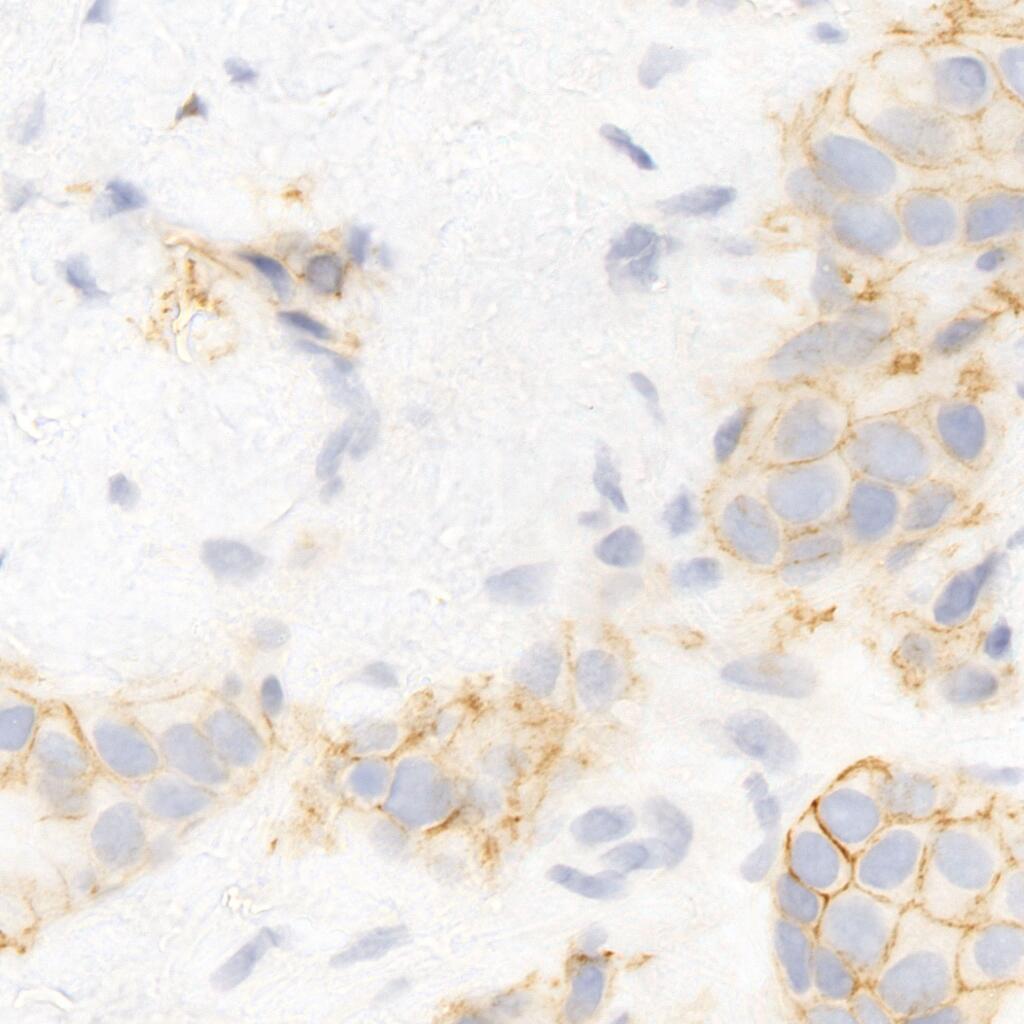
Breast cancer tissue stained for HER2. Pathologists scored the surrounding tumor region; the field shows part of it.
The region is negative for HER2 by immunohistochemistry (score 1+).